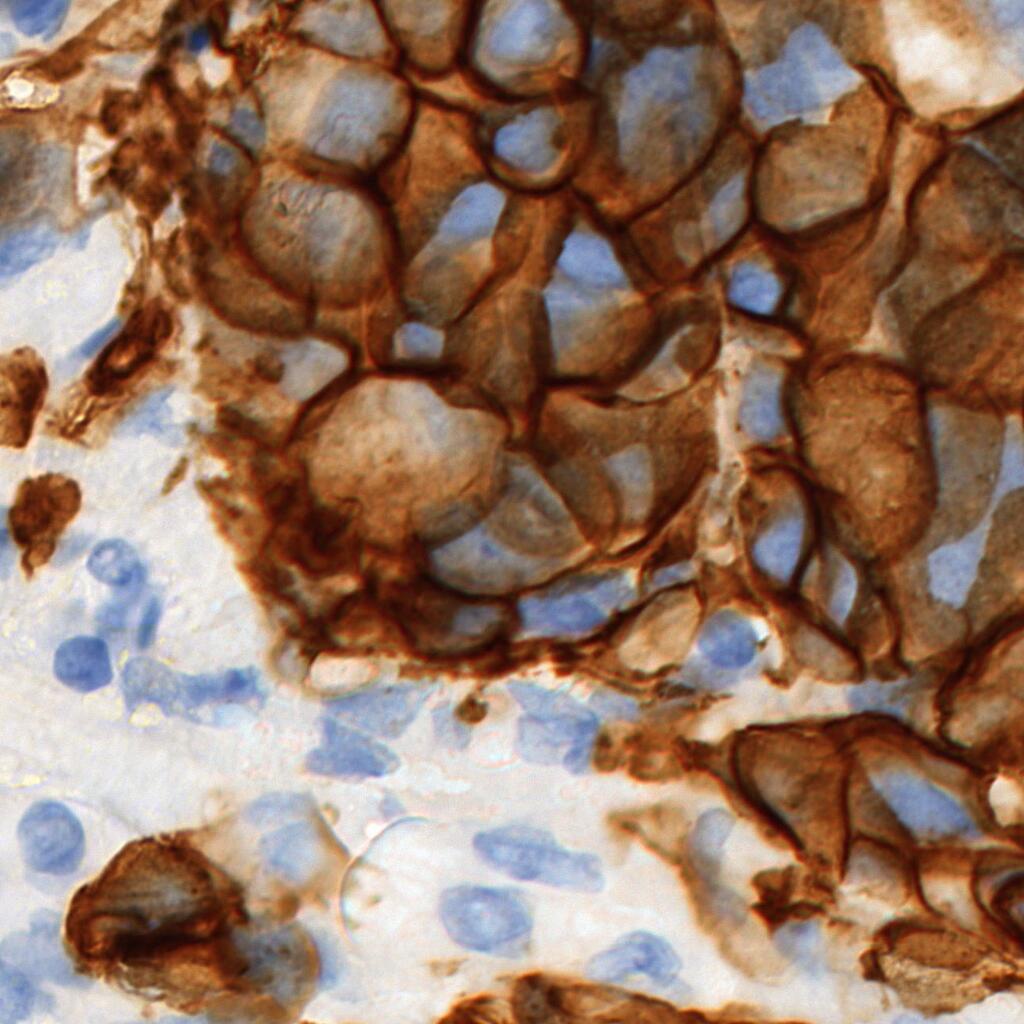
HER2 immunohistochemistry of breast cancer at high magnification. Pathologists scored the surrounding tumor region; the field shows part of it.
IHC score of the tumor region: 3+
Interpretation: positive